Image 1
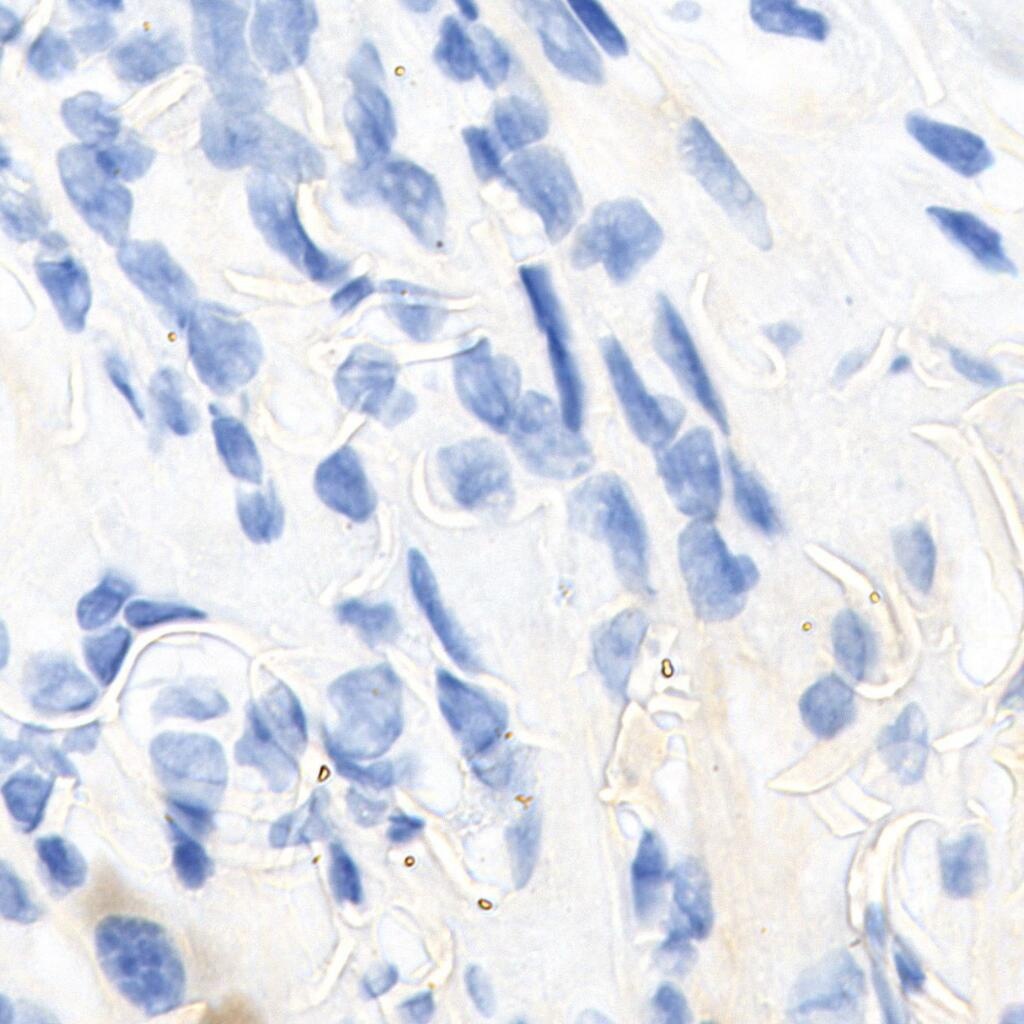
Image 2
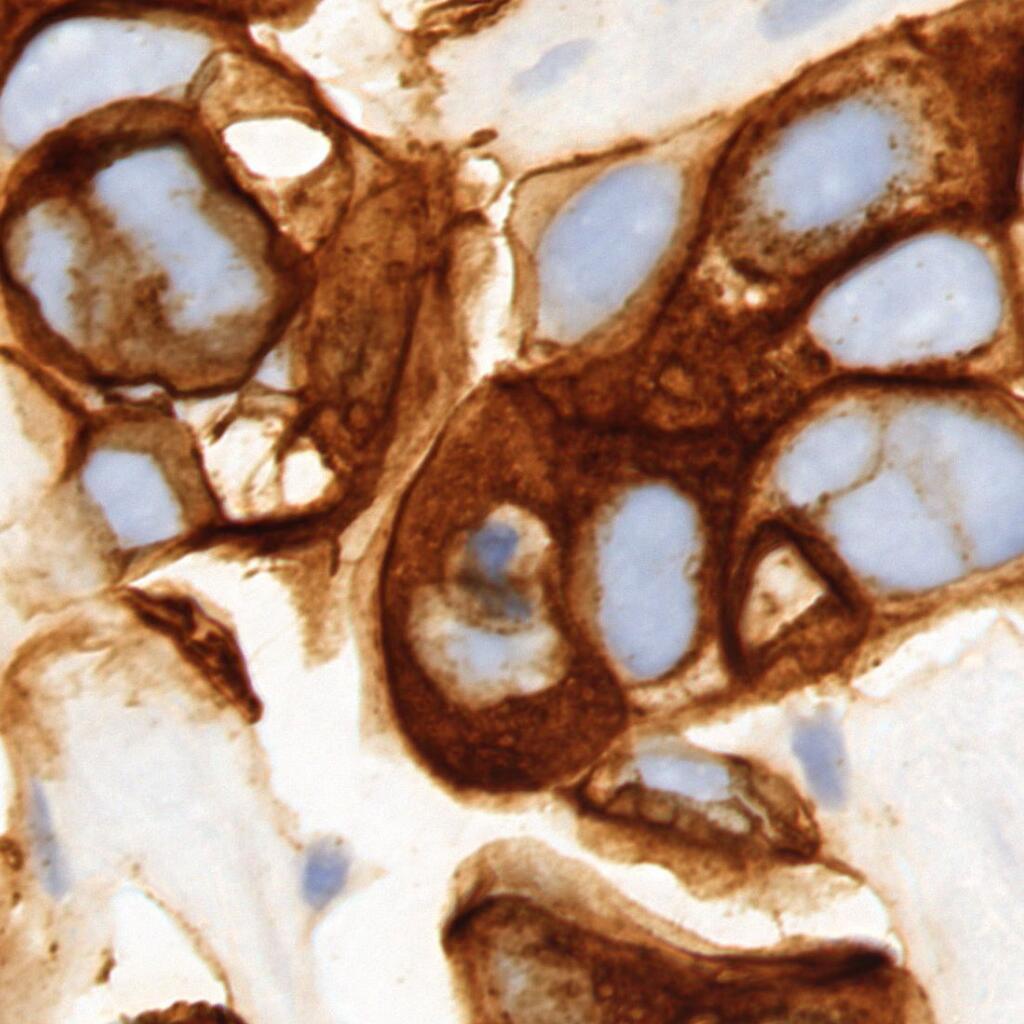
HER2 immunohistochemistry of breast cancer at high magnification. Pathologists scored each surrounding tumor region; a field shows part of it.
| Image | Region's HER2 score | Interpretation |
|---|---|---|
| 1 | 0 | negative |
| 2 | 3+ | positive |